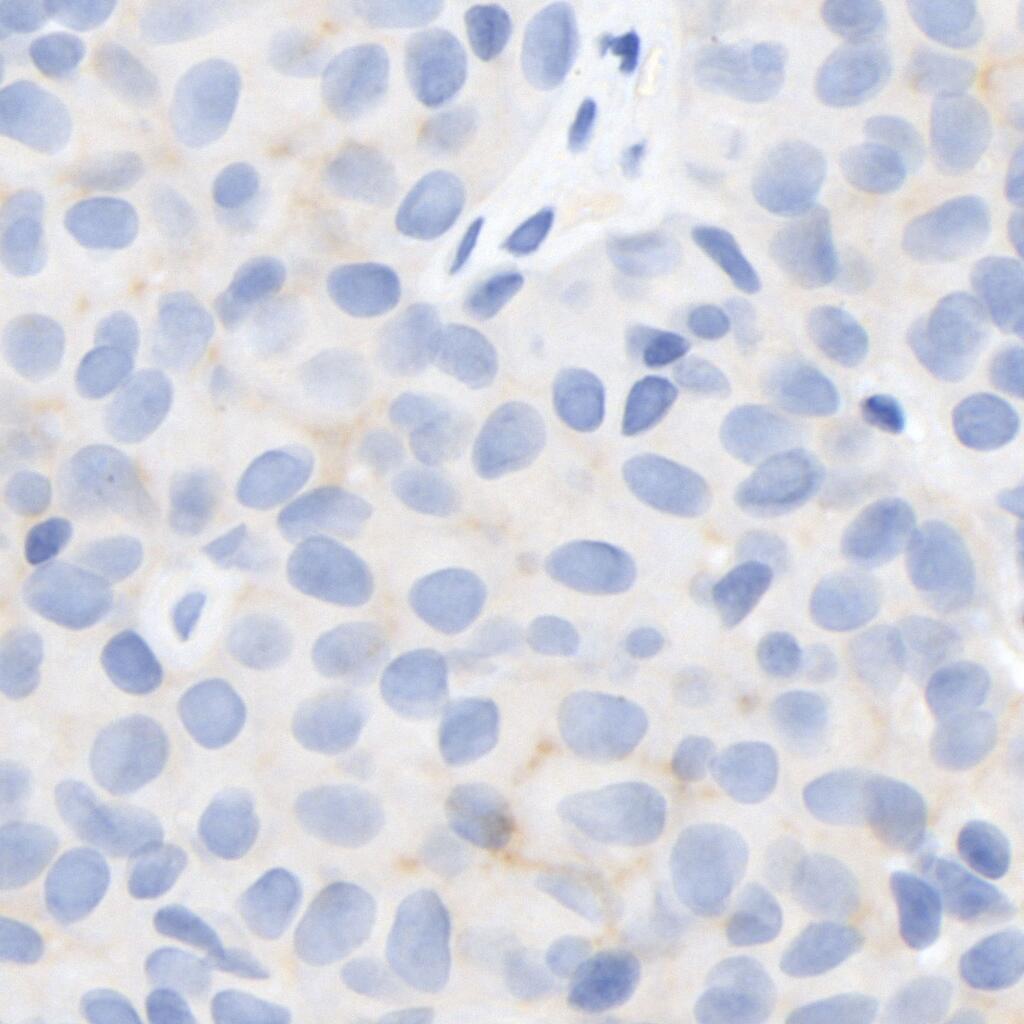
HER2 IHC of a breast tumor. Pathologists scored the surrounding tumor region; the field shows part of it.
The region is negative for HER2 by immunohistochemistry (score 0).